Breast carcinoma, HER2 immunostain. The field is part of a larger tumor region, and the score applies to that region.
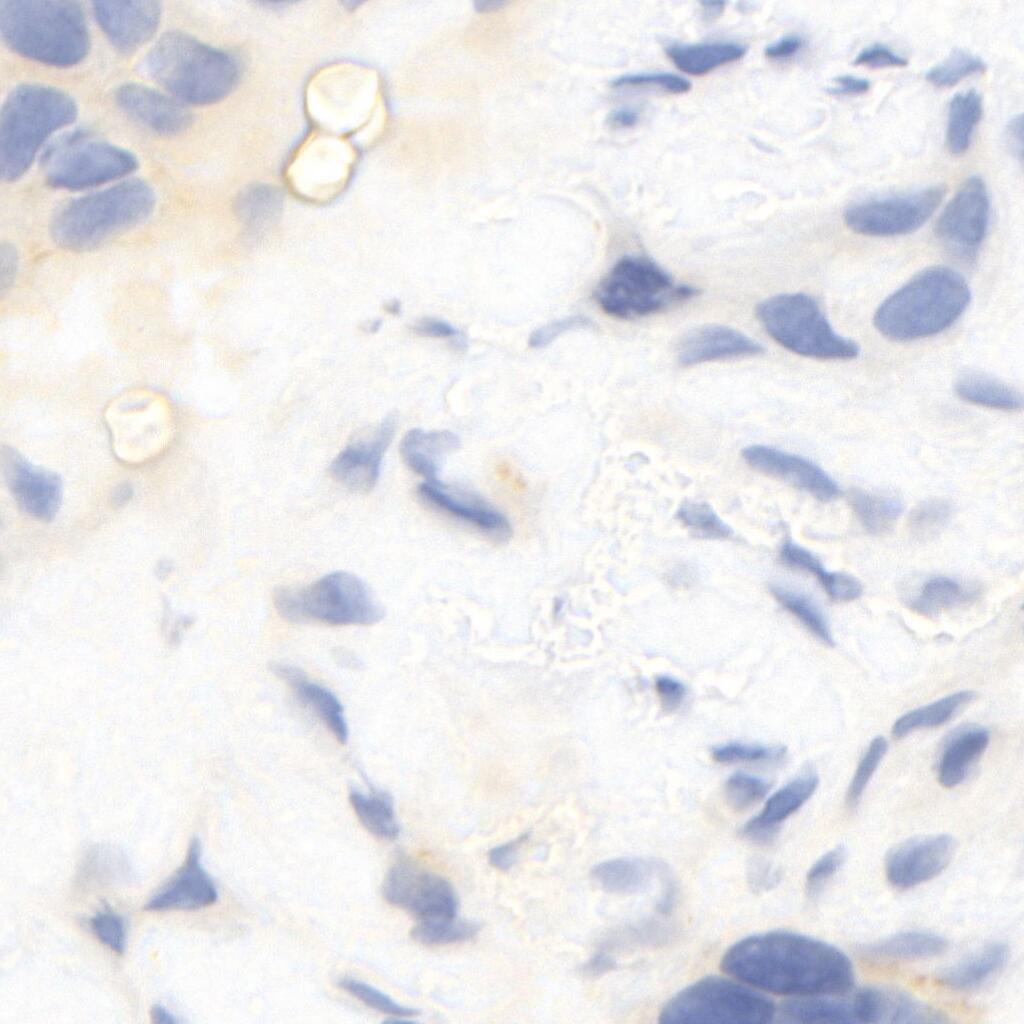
IHC score of the tumor region: 0 (negative).